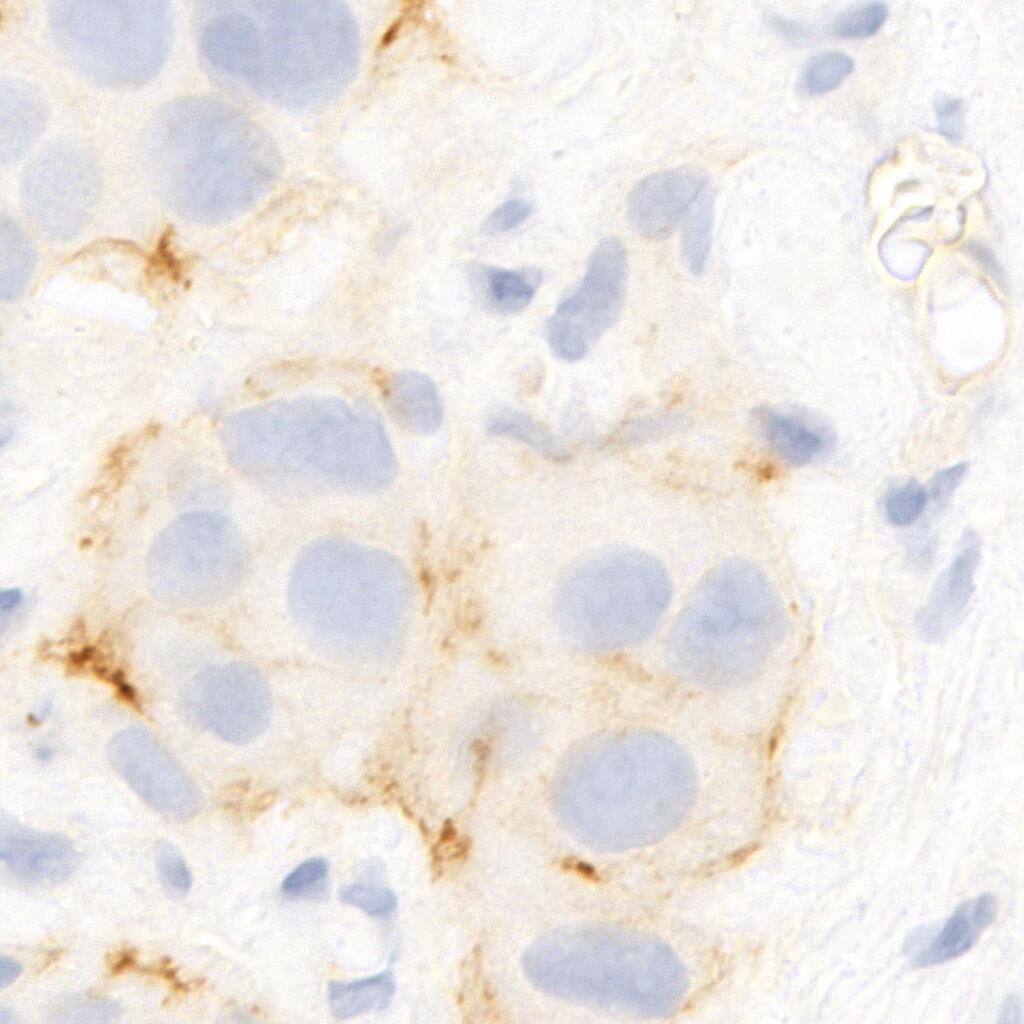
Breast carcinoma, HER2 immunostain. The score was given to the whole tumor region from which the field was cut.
HER2 score of the region: 1+
Interpretation: negative